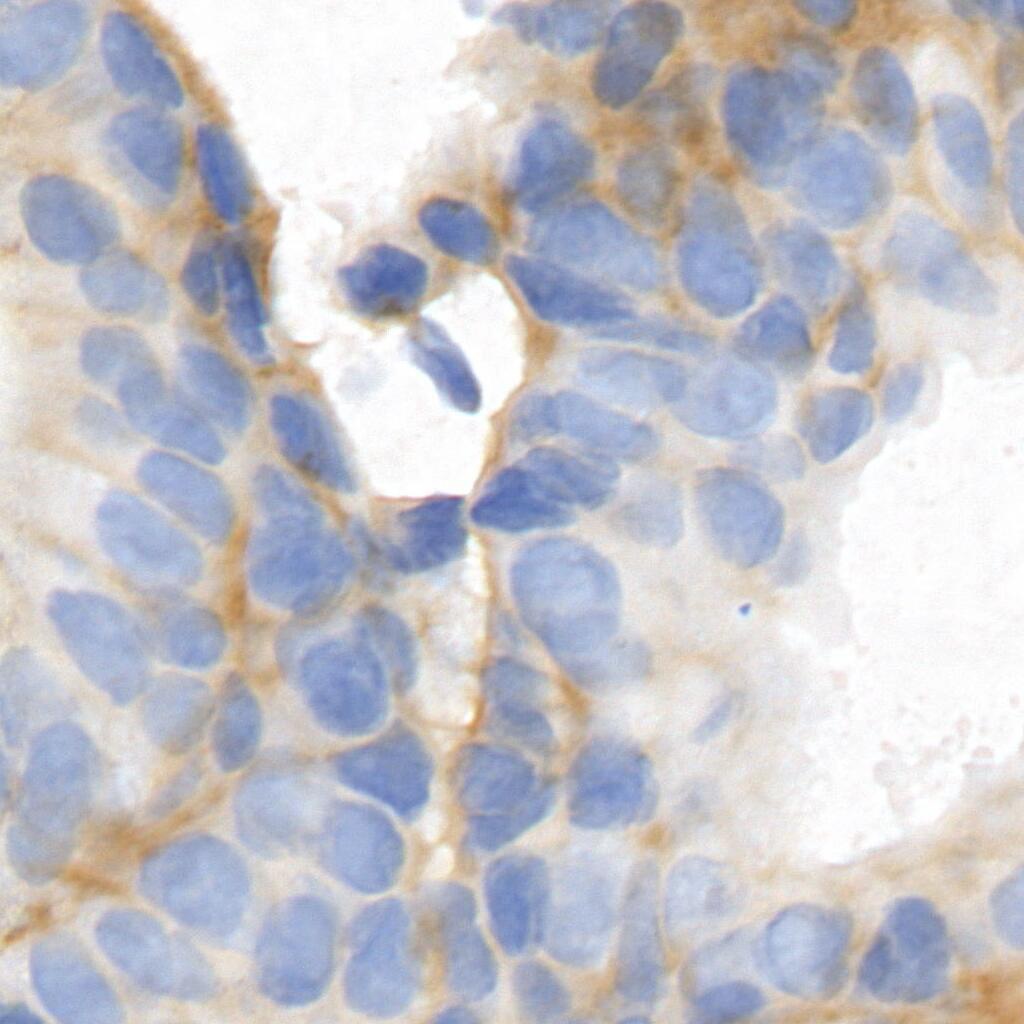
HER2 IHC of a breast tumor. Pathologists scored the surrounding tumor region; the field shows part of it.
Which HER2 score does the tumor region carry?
HER2 score of the region: 1+ (negative).